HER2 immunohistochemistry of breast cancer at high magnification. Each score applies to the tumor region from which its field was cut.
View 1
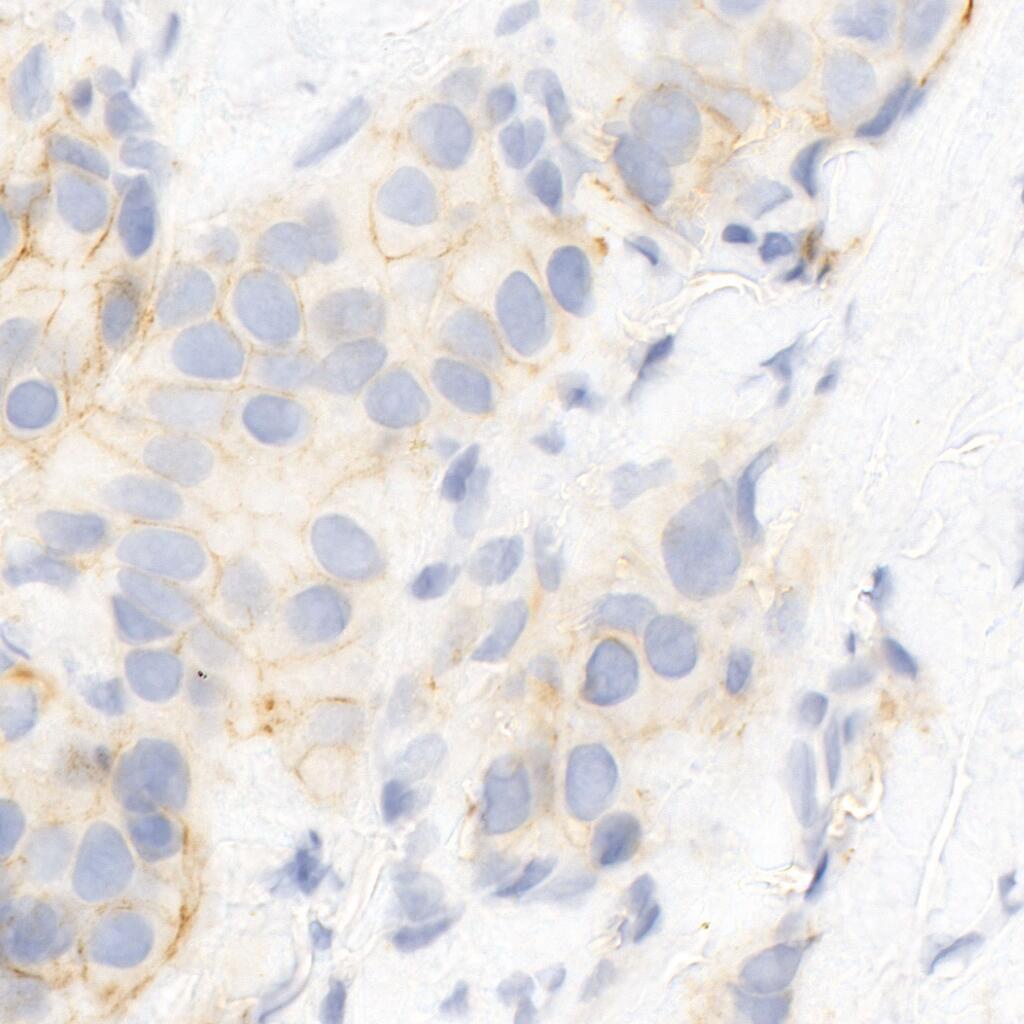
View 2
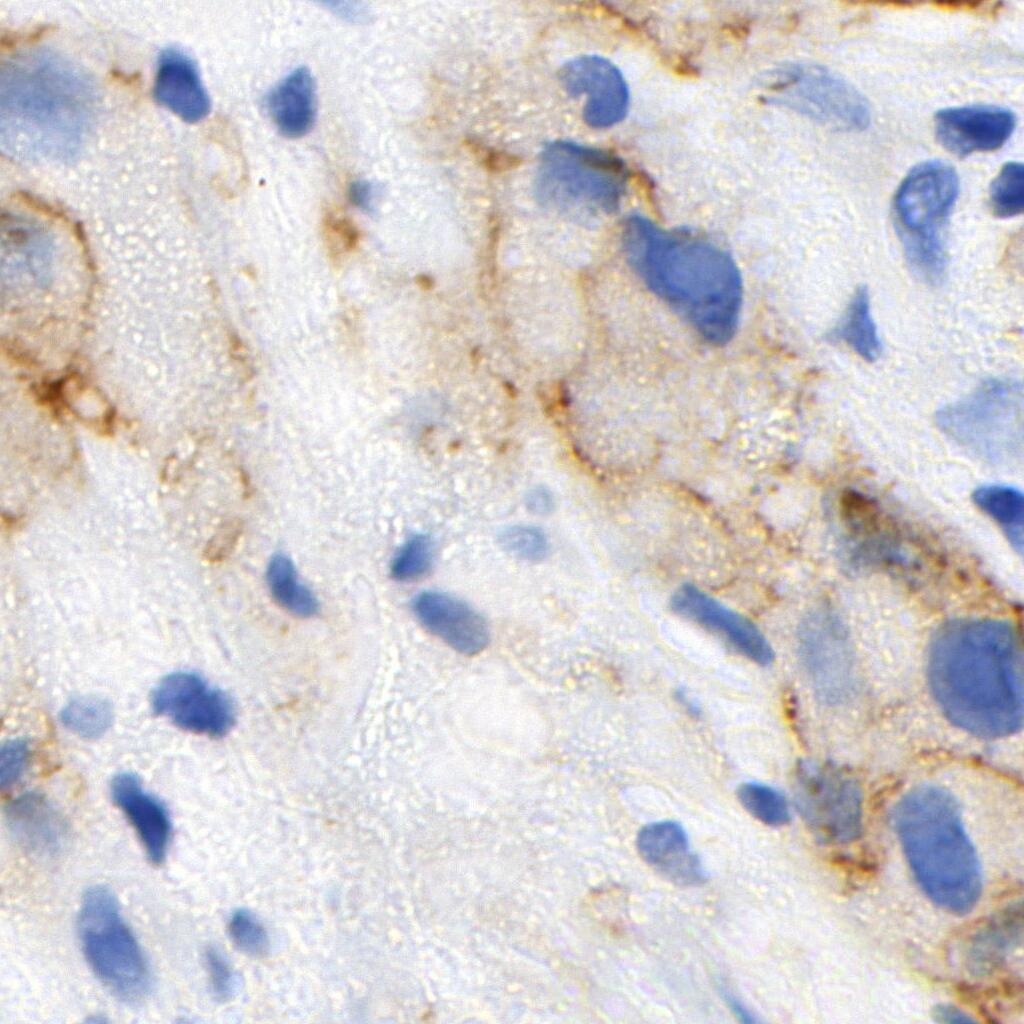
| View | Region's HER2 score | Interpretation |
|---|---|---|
| 1 | 1+ | negative |
| 2 | 2+ | equivocal |